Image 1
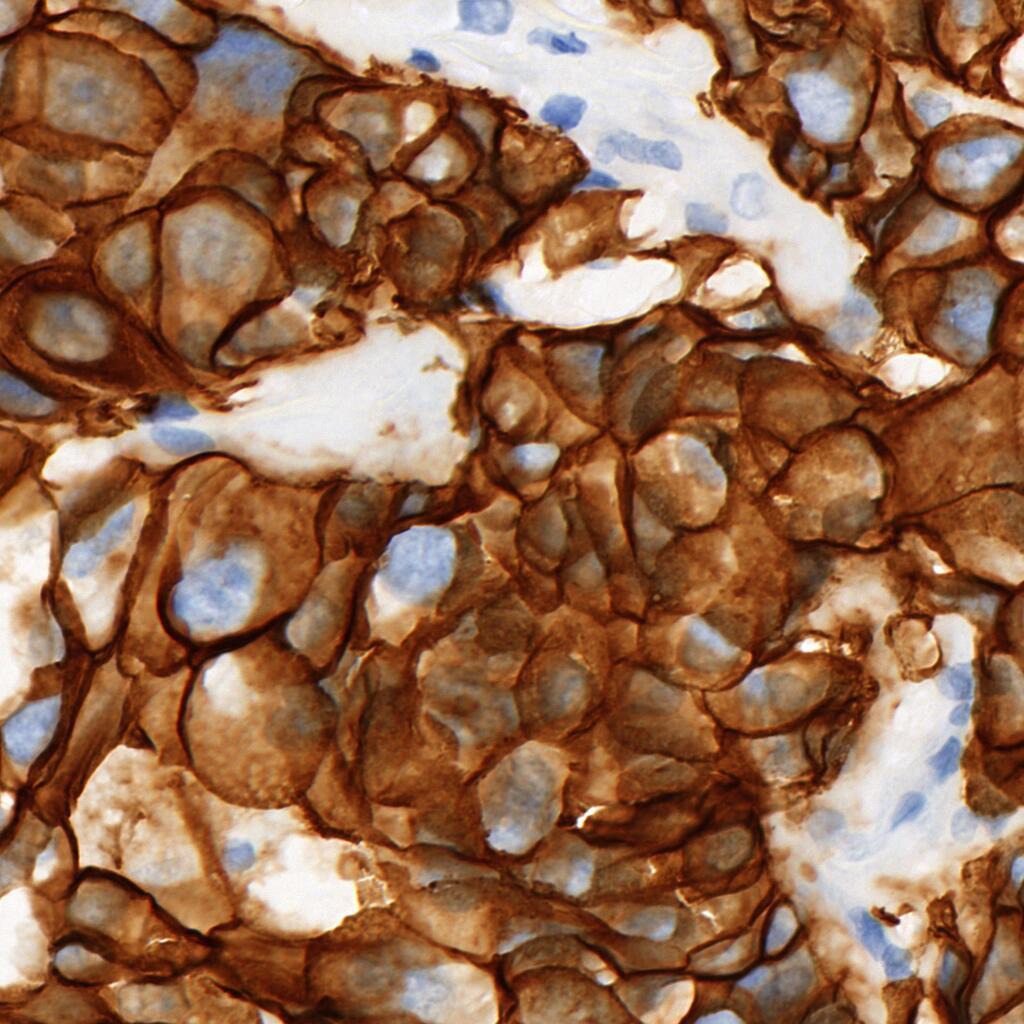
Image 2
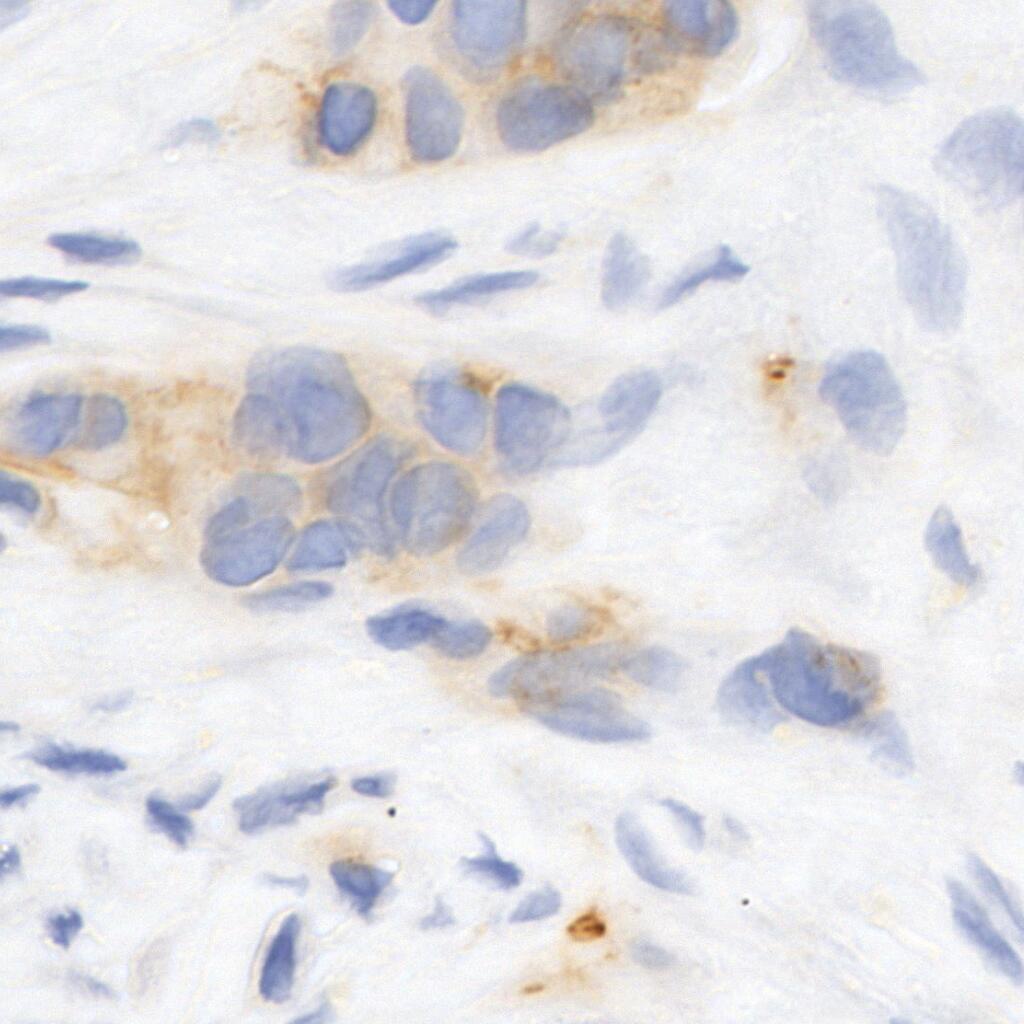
Immunostain for HER2 (ERBB2) on breast carcinoma, high-power view.
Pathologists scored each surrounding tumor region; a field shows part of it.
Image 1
IHC score of the tumor region: 3+
Interpretation: positive
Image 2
HER2 score of the region: 1+
Interpretation: negative